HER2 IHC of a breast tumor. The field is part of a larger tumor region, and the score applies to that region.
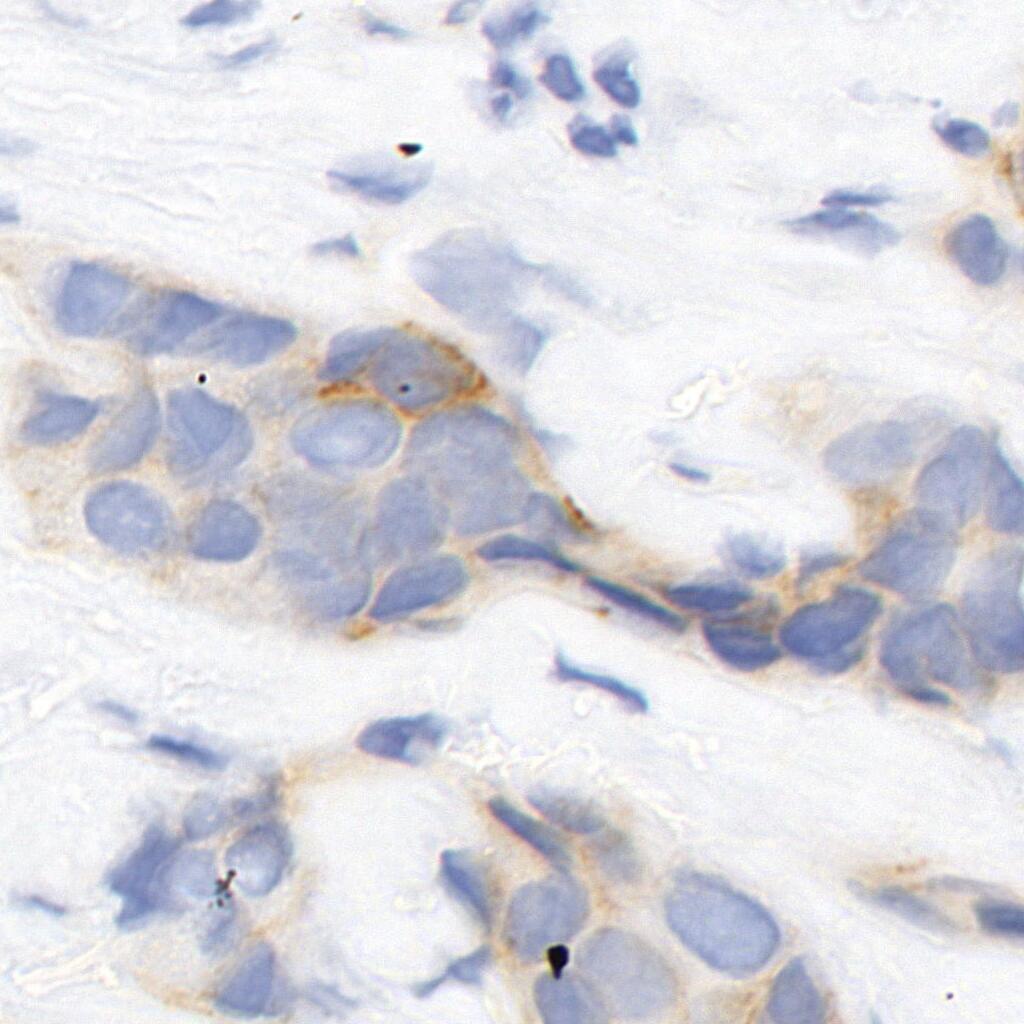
IHC score of the tumor region: 1+
Interpretation: negative